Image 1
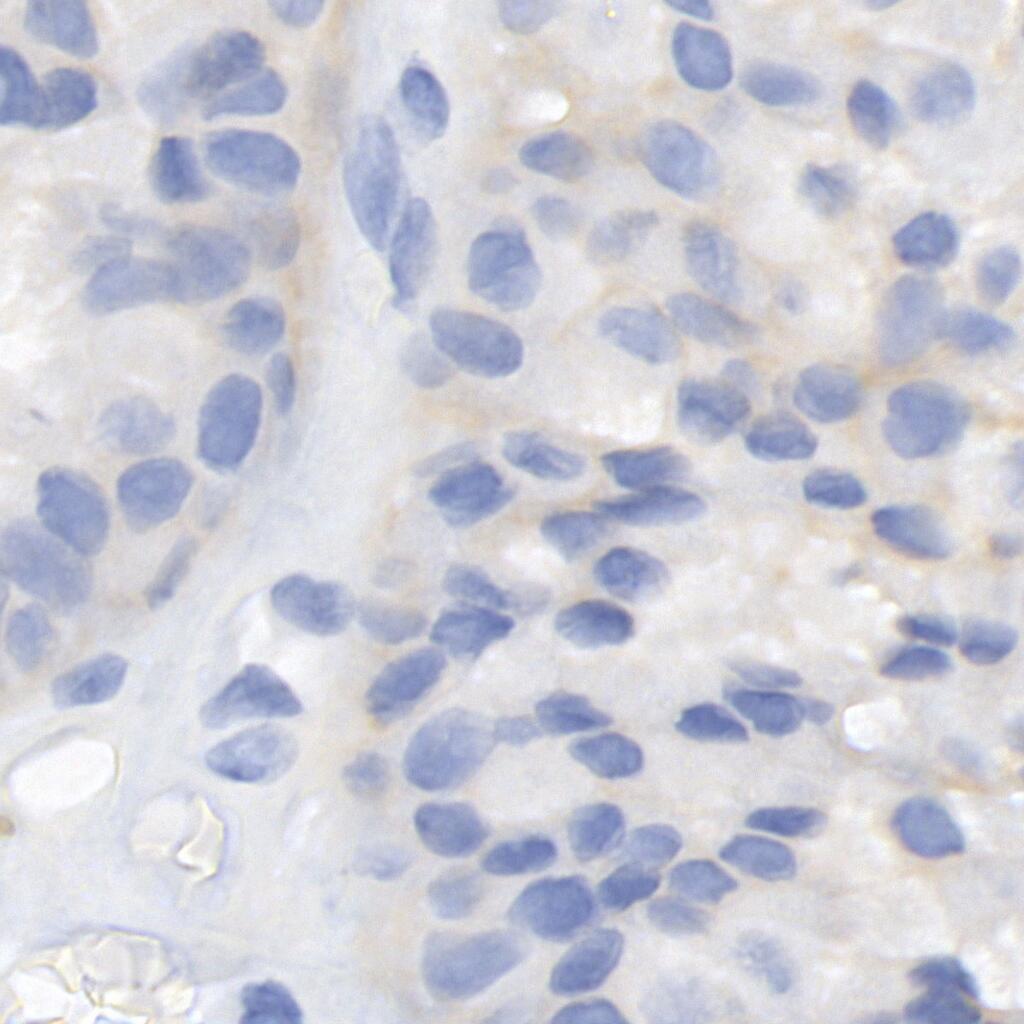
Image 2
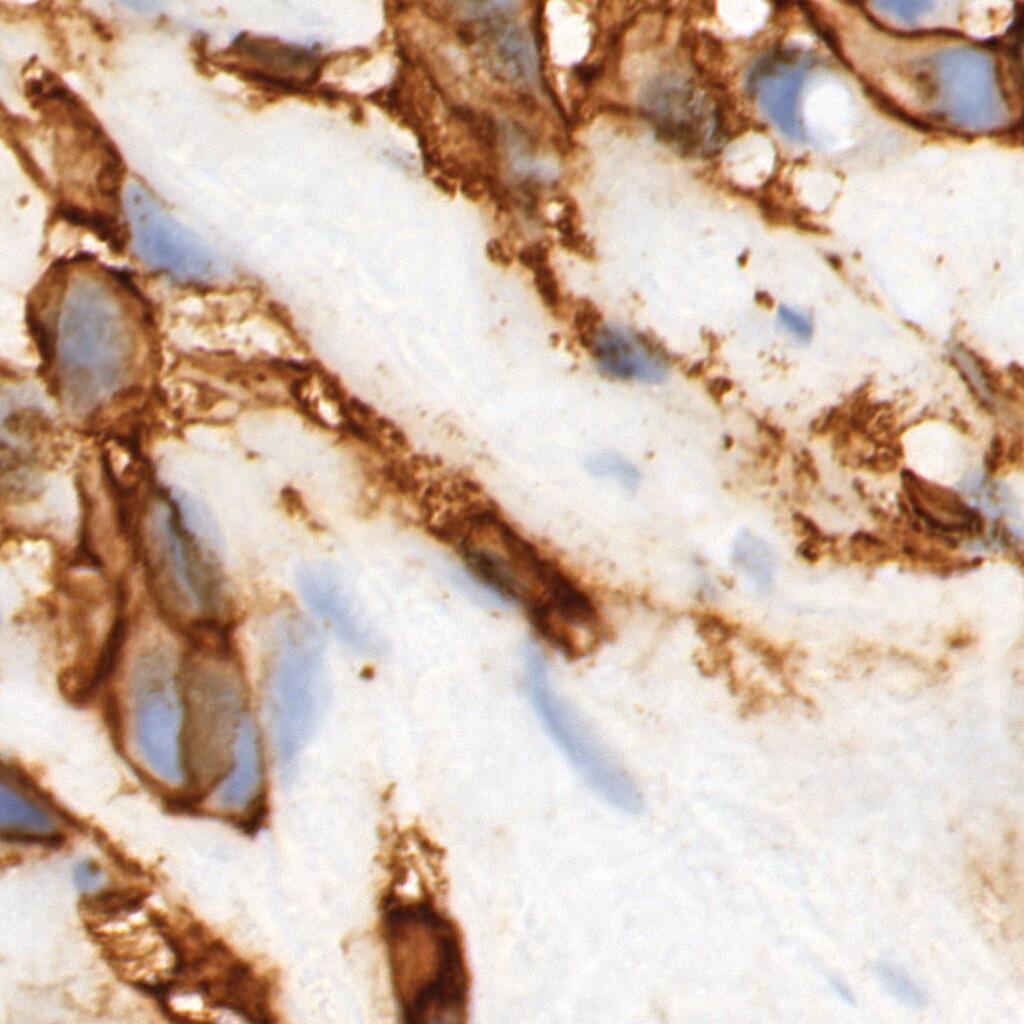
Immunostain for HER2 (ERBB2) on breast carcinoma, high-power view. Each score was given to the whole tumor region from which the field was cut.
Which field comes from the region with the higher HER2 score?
The region of Image 2 (3+) scores higher than the region of Image 1 (0).
Image 1: negative.
Image 2: positive.